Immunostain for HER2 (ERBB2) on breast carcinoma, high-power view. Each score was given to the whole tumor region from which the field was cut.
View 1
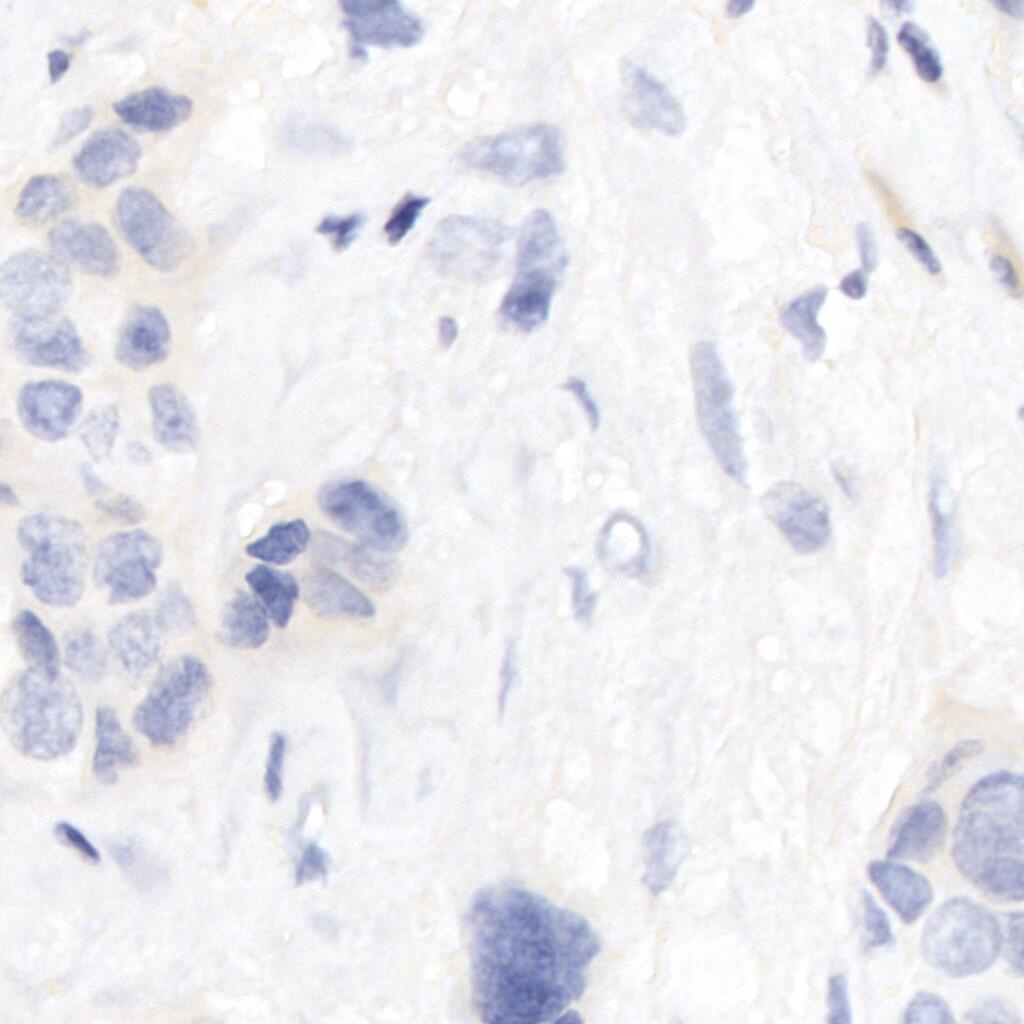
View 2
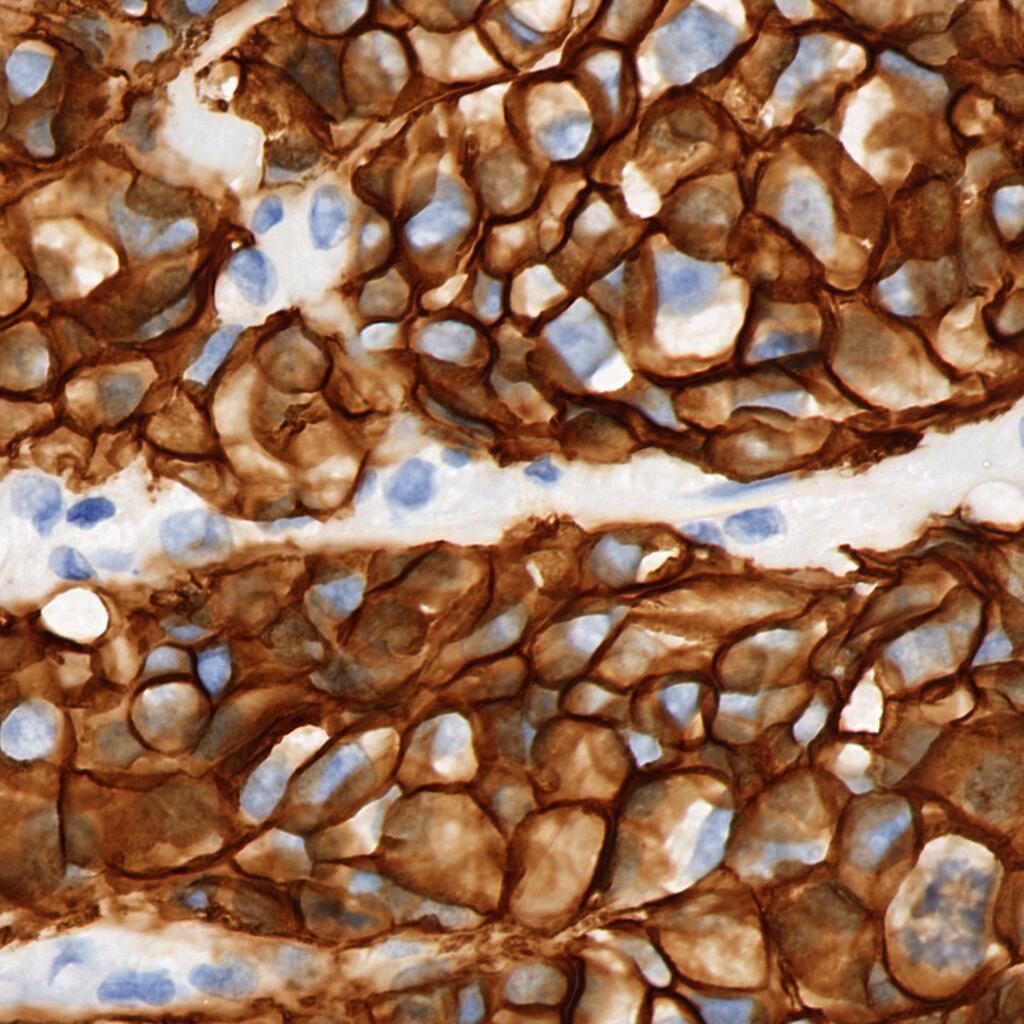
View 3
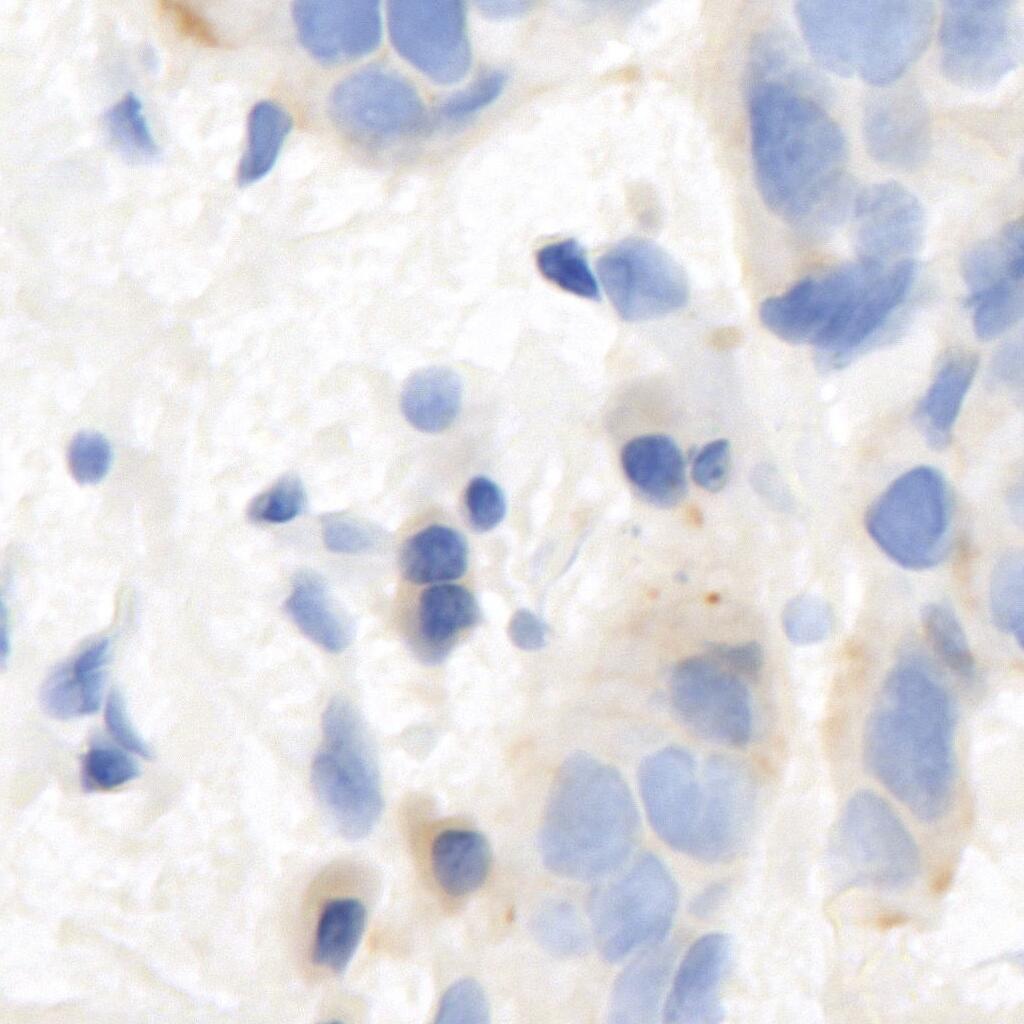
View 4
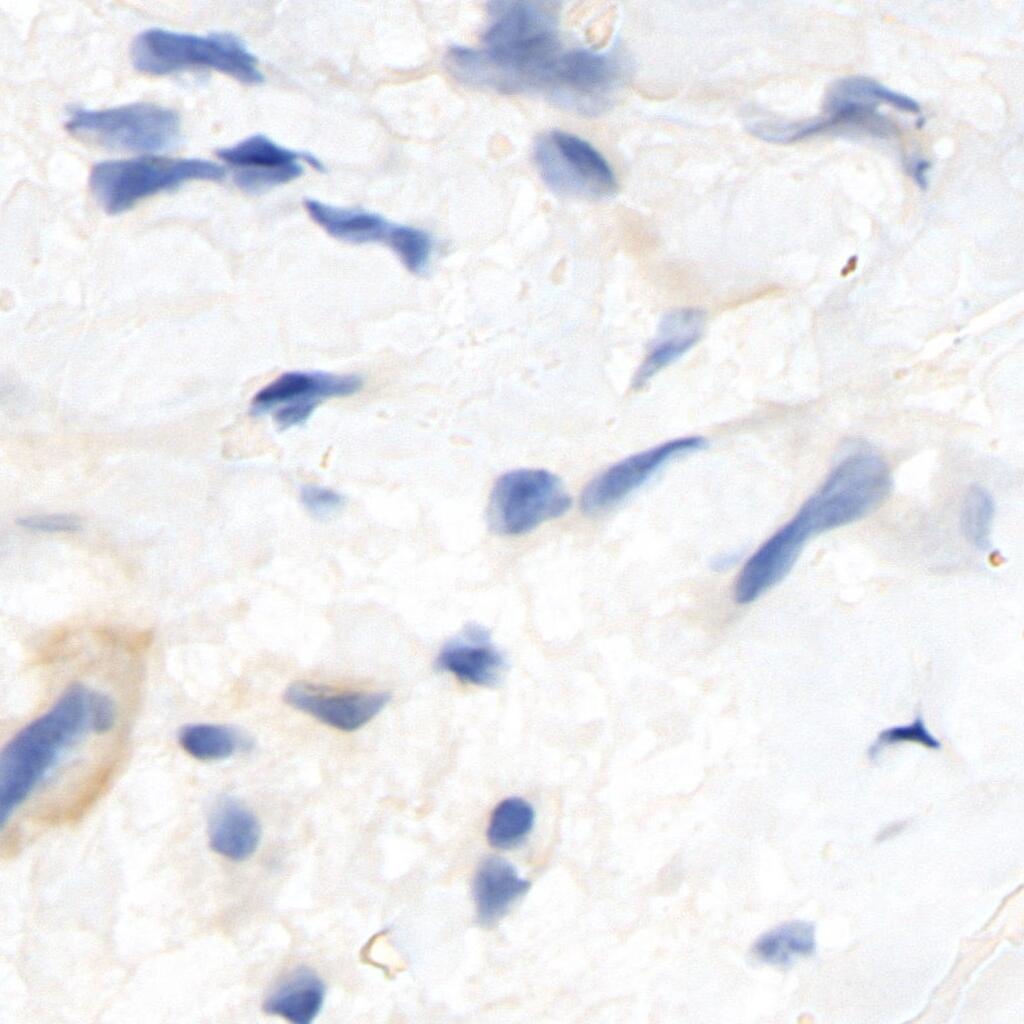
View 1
HER2 score of the region: 0 (negative).
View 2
Region's HER2 IHC score: 3+ (positive).
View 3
The region scores 1+, which is negative.
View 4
The region scores 0, which is negative.